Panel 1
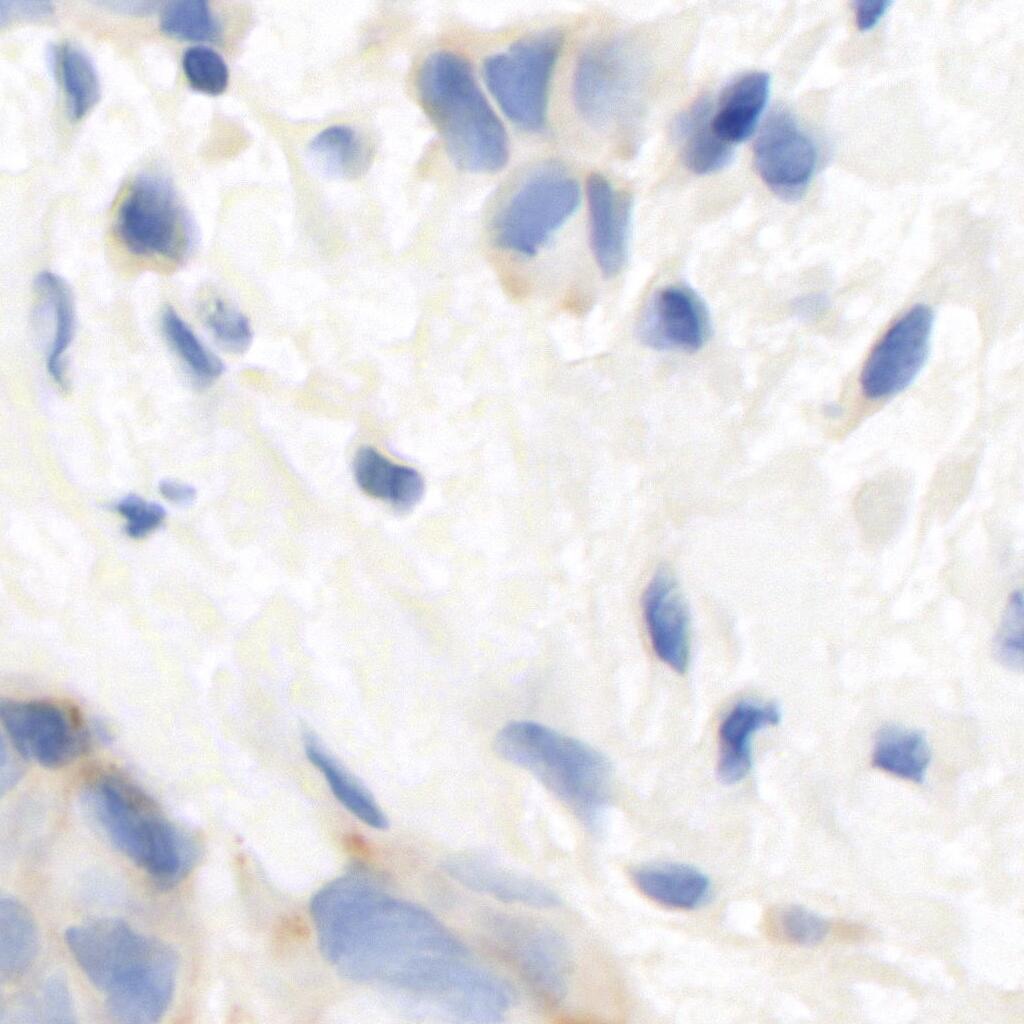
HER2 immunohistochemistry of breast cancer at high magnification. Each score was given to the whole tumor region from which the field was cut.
The region is negative for HER2 by immunohistochemistry (score 1+).
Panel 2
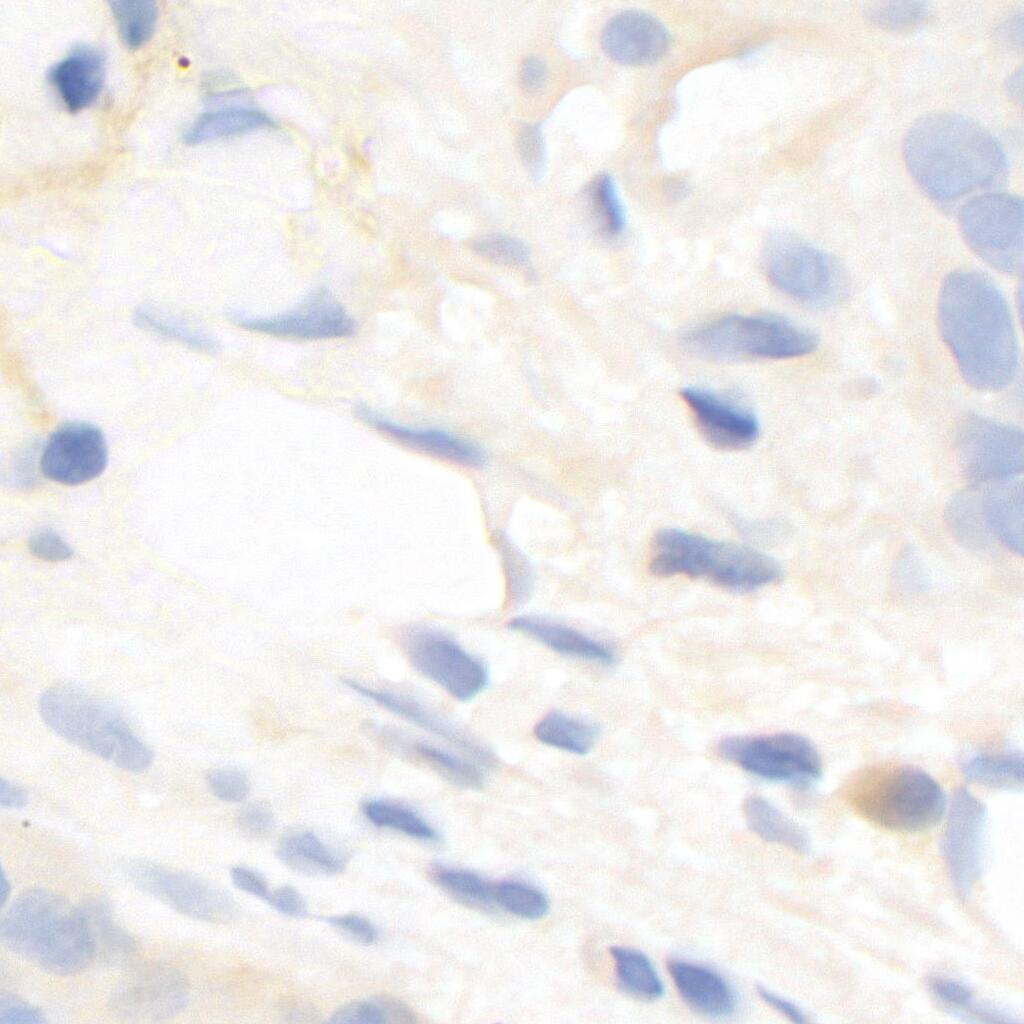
Region's HER2 IHC score: 0 (negative).
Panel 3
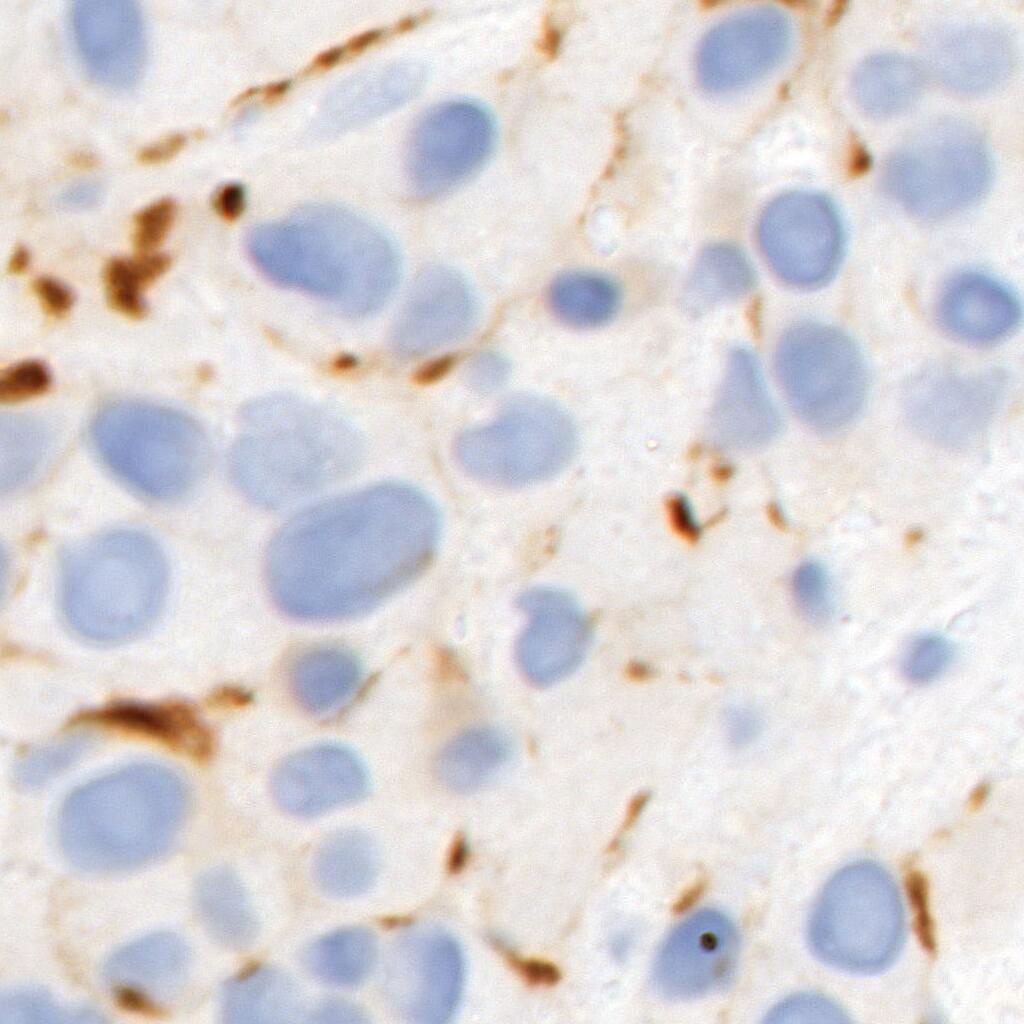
The region is negative for HER2 by immunohistochemistry (score 1+).
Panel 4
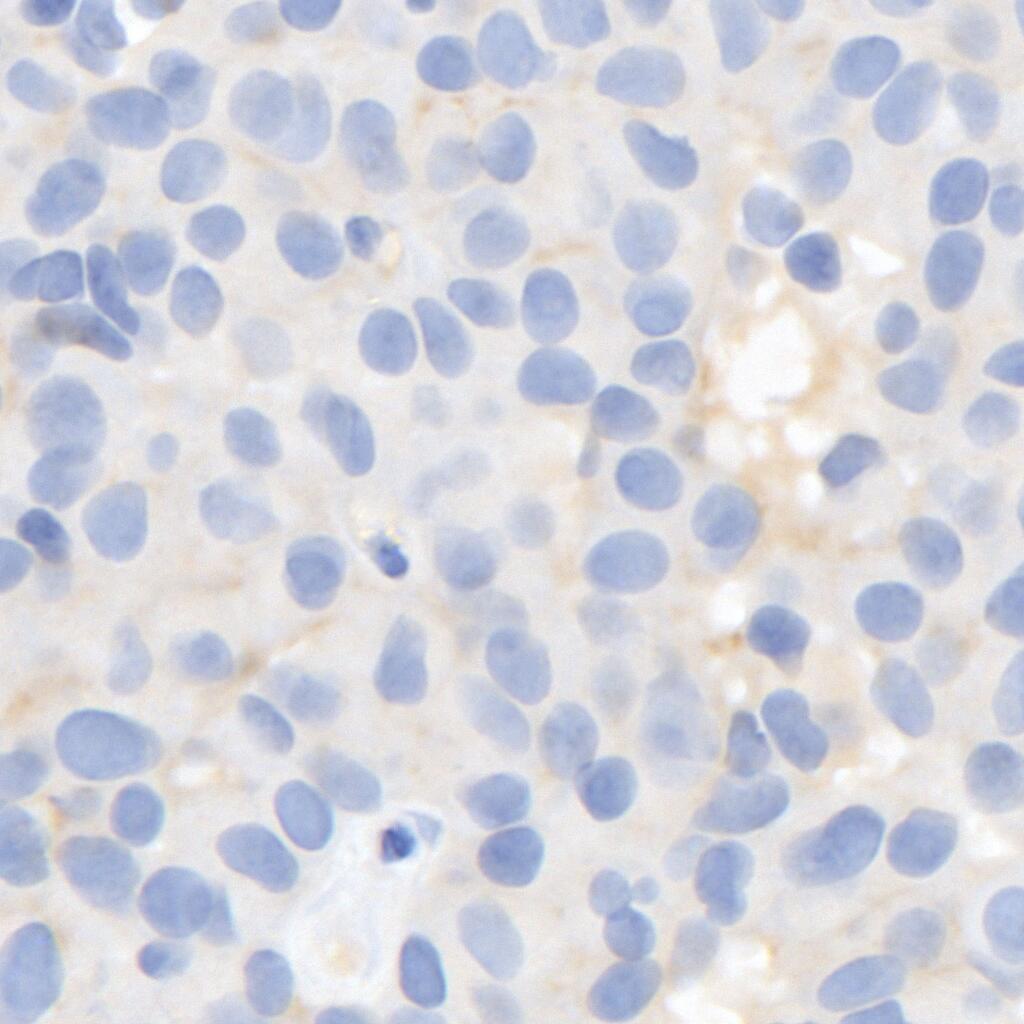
The region scores 0, which is negative.